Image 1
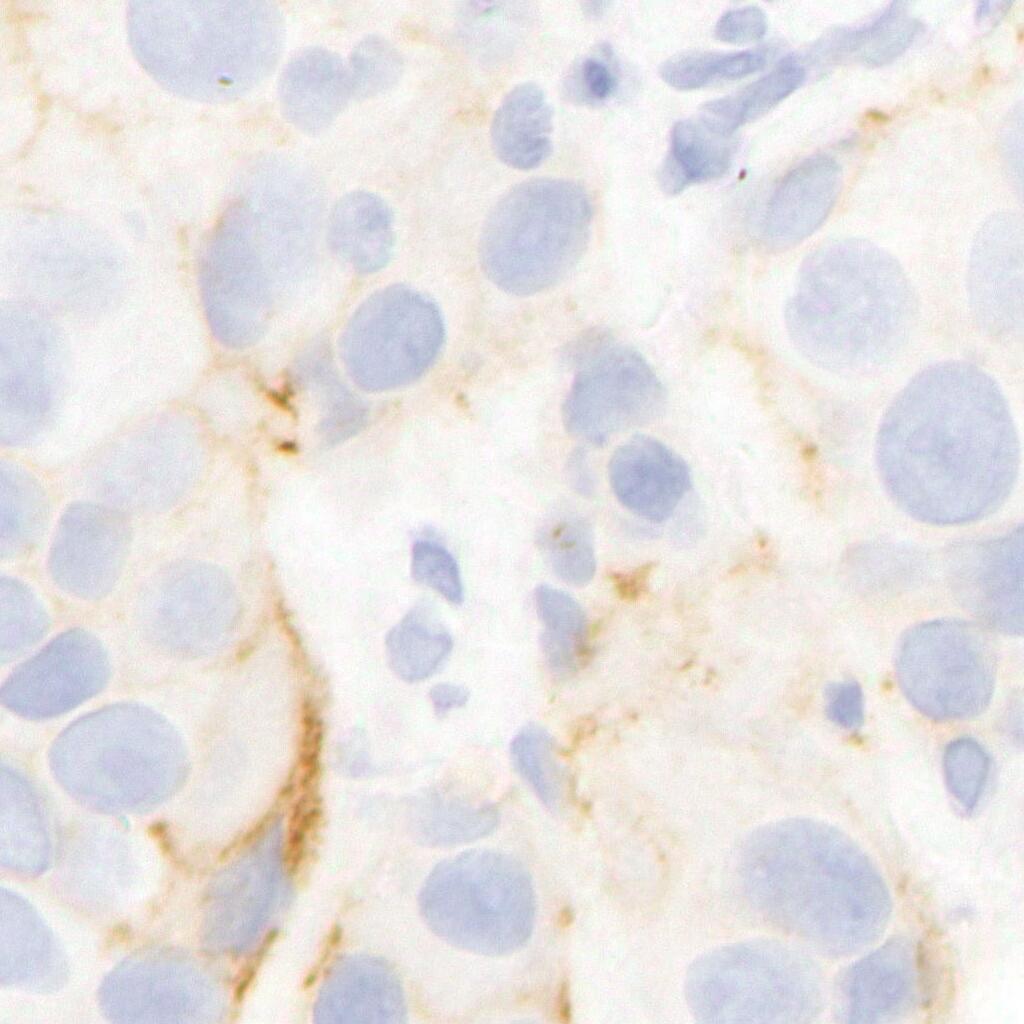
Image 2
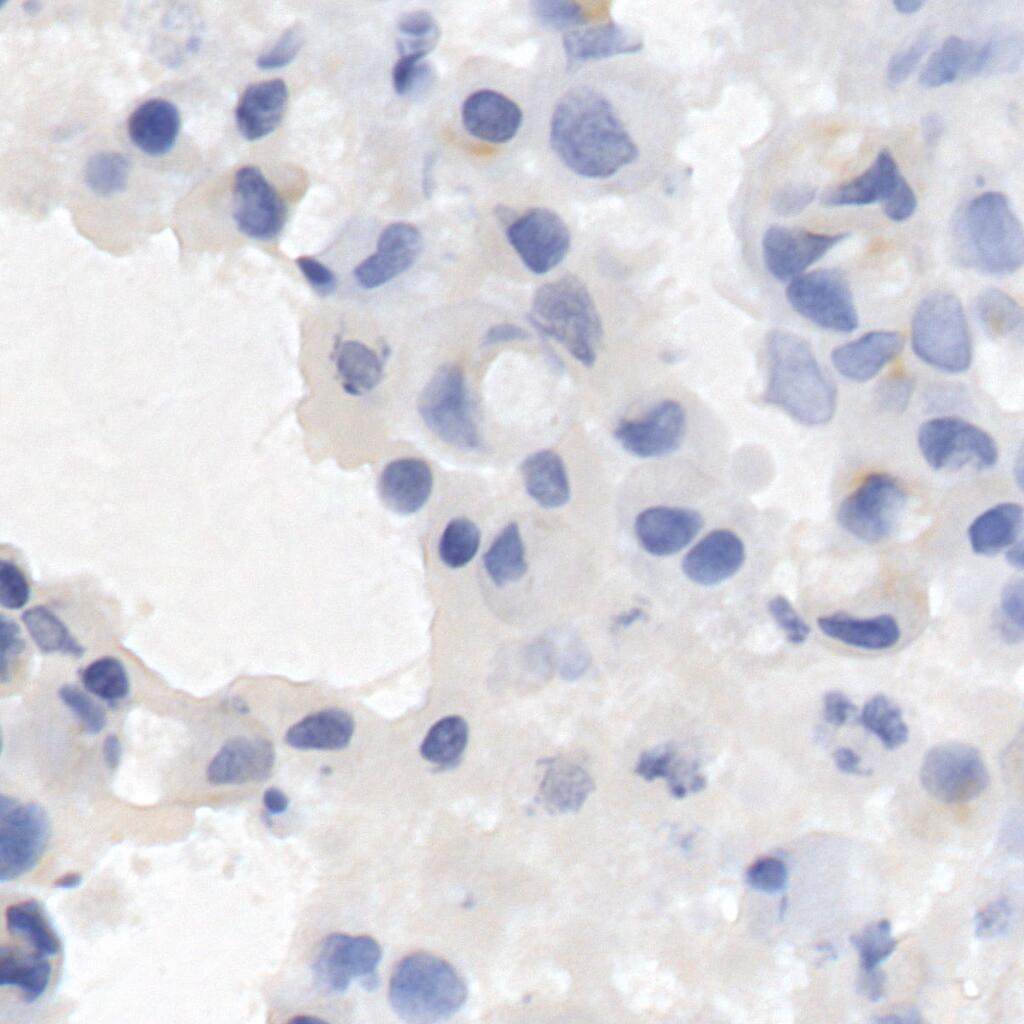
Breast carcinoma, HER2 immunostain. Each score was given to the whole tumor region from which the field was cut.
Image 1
IHC score of the tumor region: 1+
Interpretation: negative
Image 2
Region's HER2 IHC score: 0
Interpretation: negative